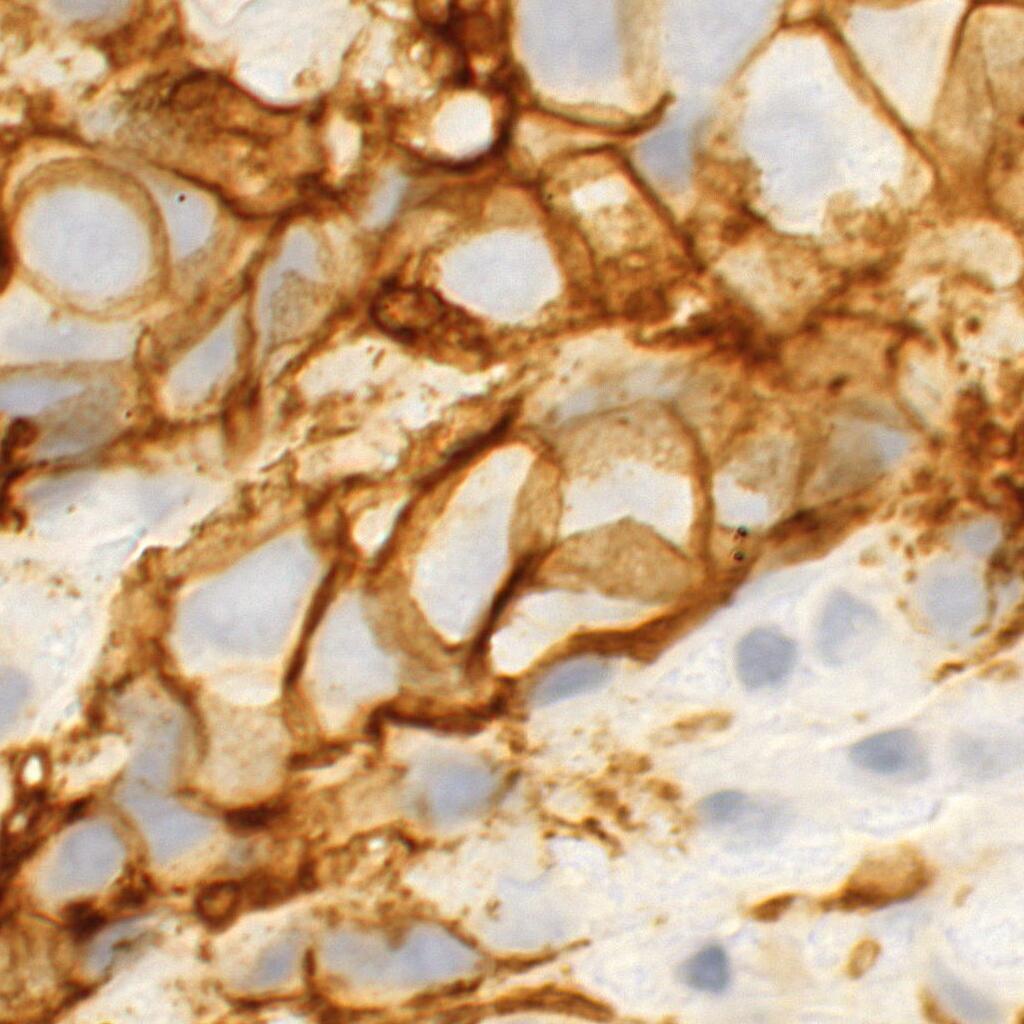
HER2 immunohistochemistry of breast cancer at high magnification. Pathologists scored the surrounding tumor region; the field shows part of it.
HER2 score of the region: 3+
Interpretation: positive